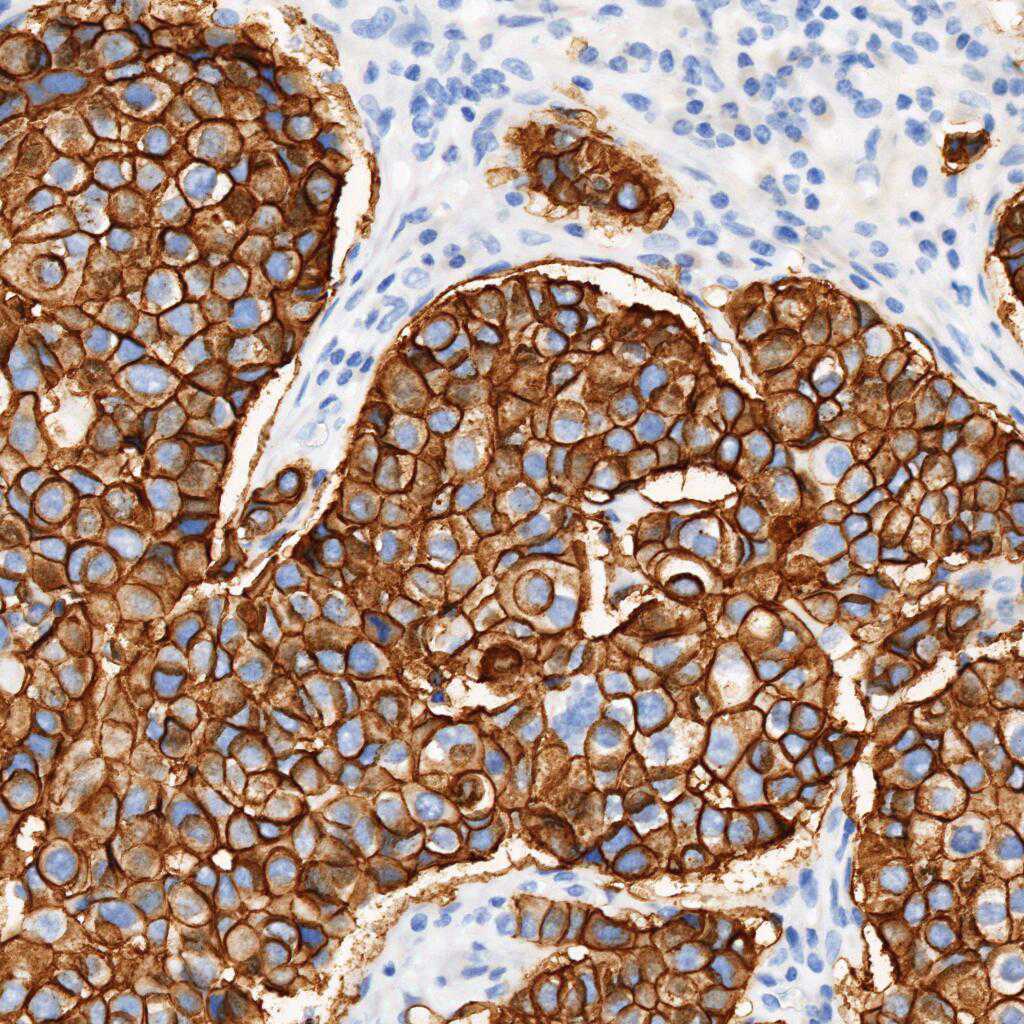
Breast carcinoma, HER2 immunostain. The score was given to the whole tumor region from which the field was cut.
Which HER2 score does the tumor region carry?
IHC score of the tumor region: 3+, positive. This score means strong, complete circumferential membrane staining in more than 10% of tumor cells.